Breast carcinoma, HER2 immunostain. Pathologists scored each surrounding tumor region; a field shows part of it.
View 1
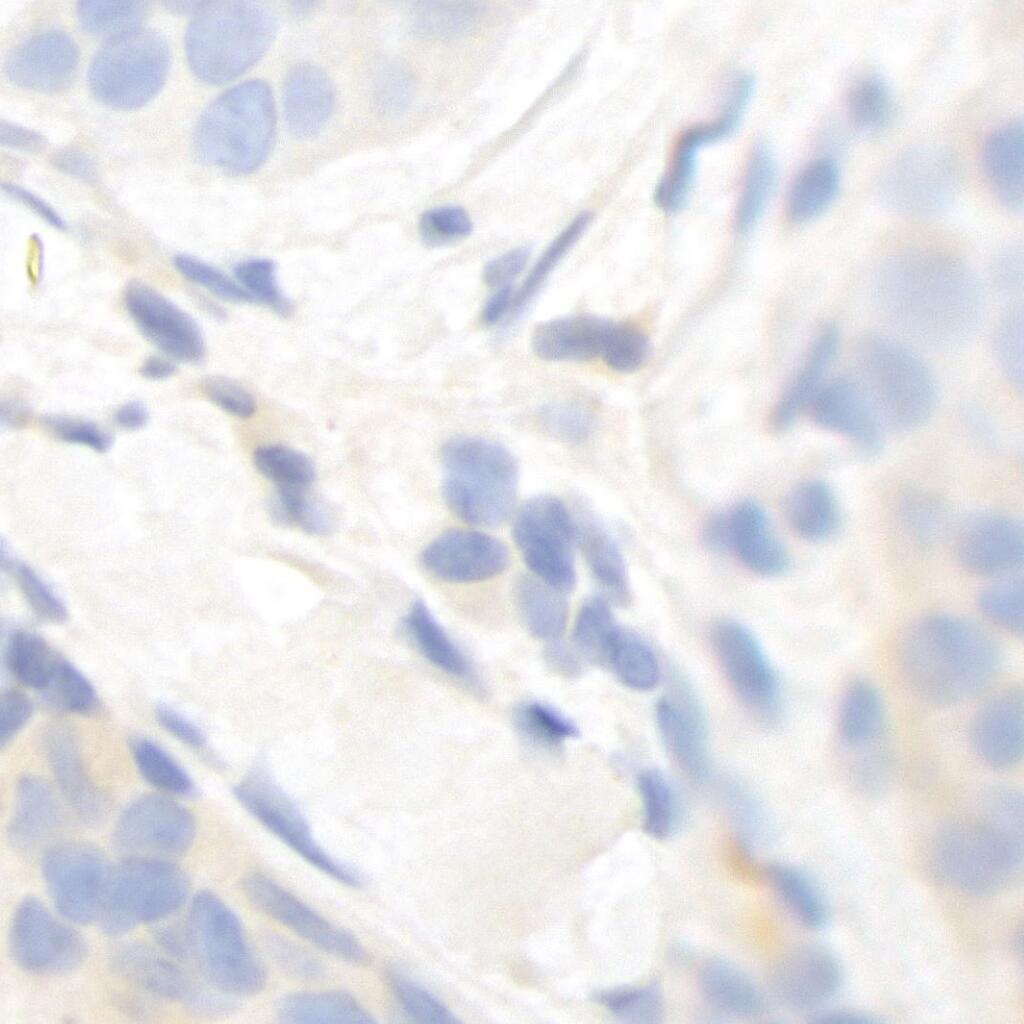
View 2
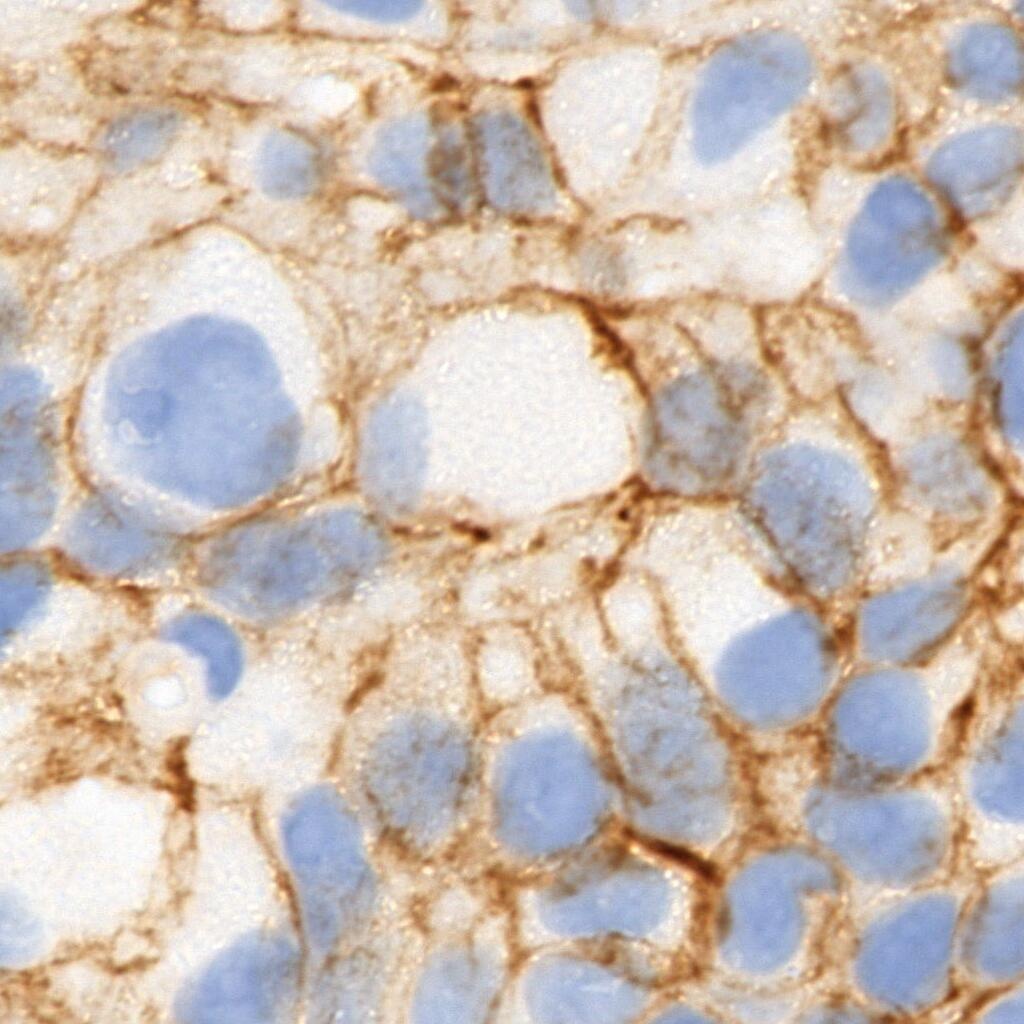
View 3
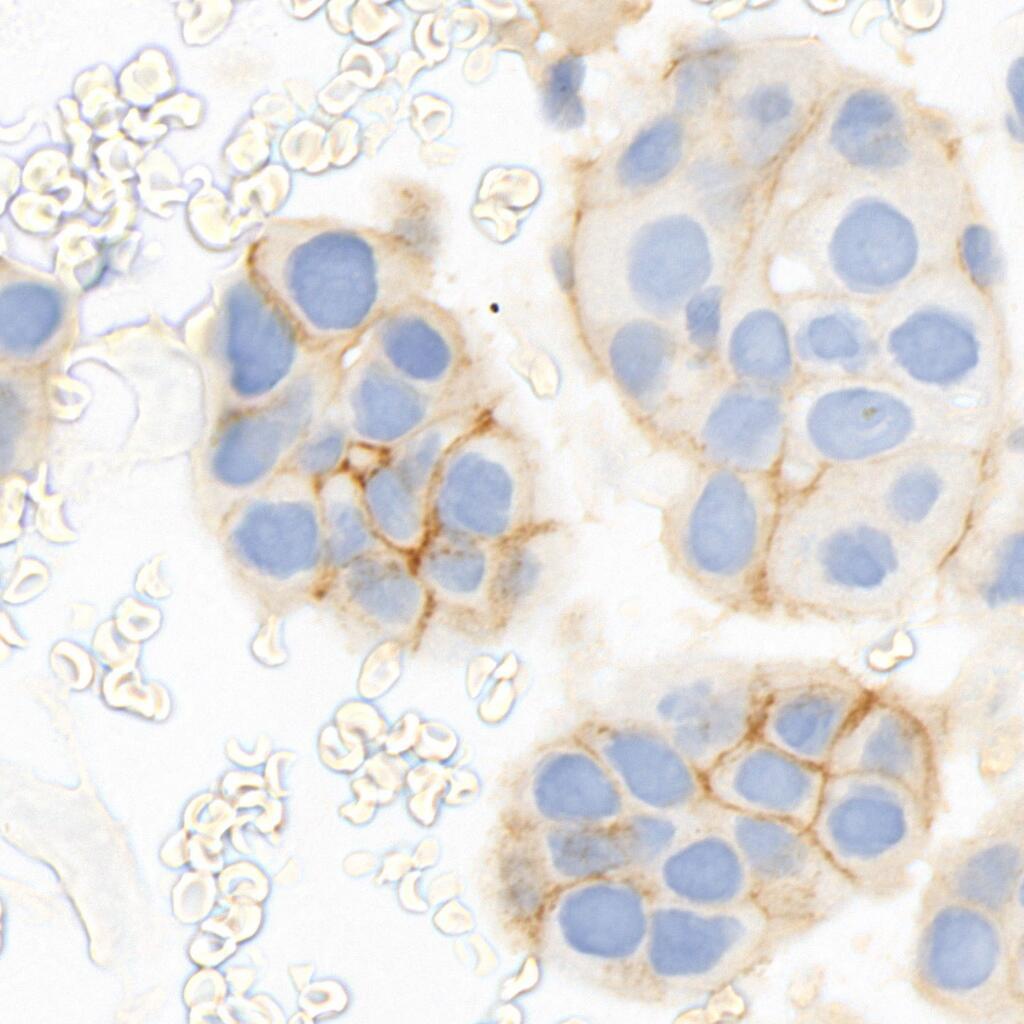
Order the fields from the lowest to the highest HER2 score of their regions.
View 1 (0), View 3 (1+), View 2 (2+).
View 1: negative.
View 2: equivocal.
View 3: negative.